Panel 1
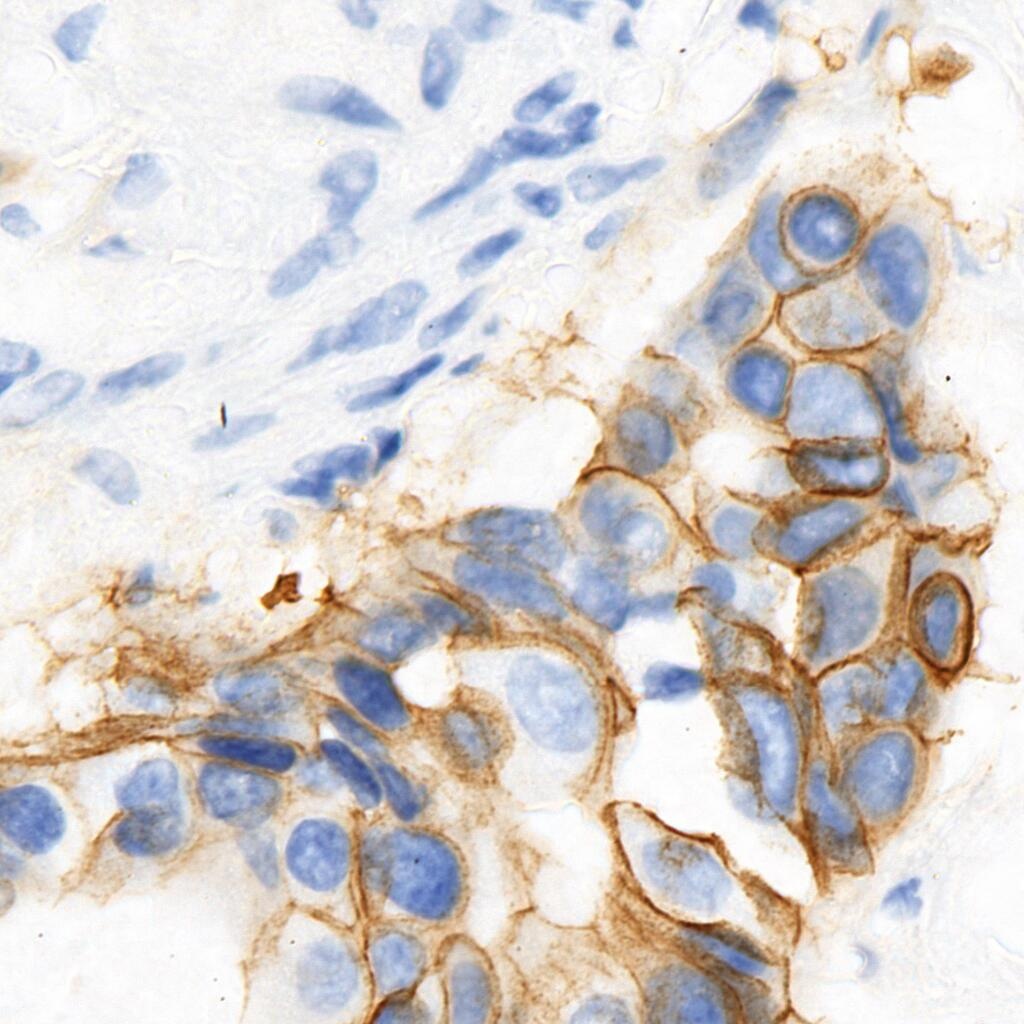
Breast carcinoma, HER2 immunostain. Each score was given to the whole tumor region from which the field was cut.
The region scores 2+, a score defined as weak to moderate circumferential membrane staining in over 10% of tumor cells. The result is equivocal.
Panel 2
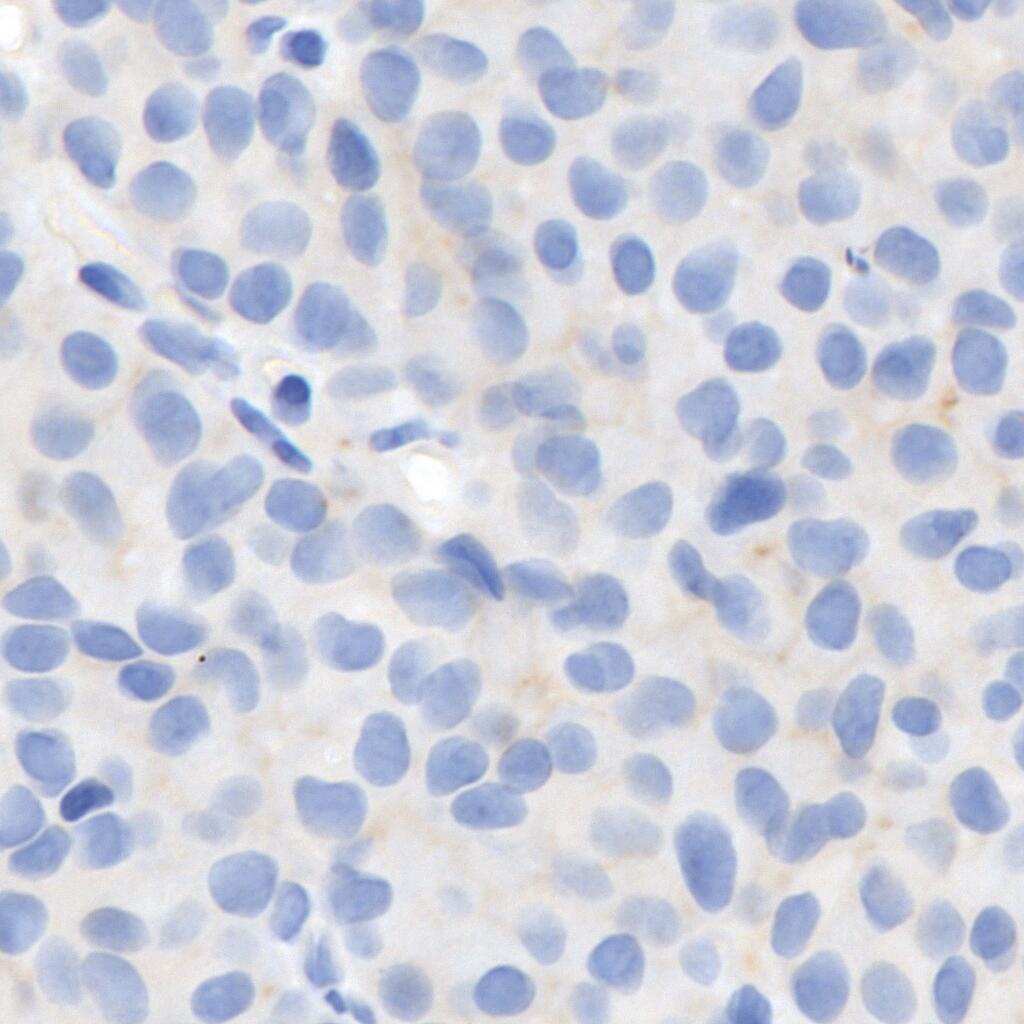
The region is negative for HER2 by immunohistochemistry (score 0).
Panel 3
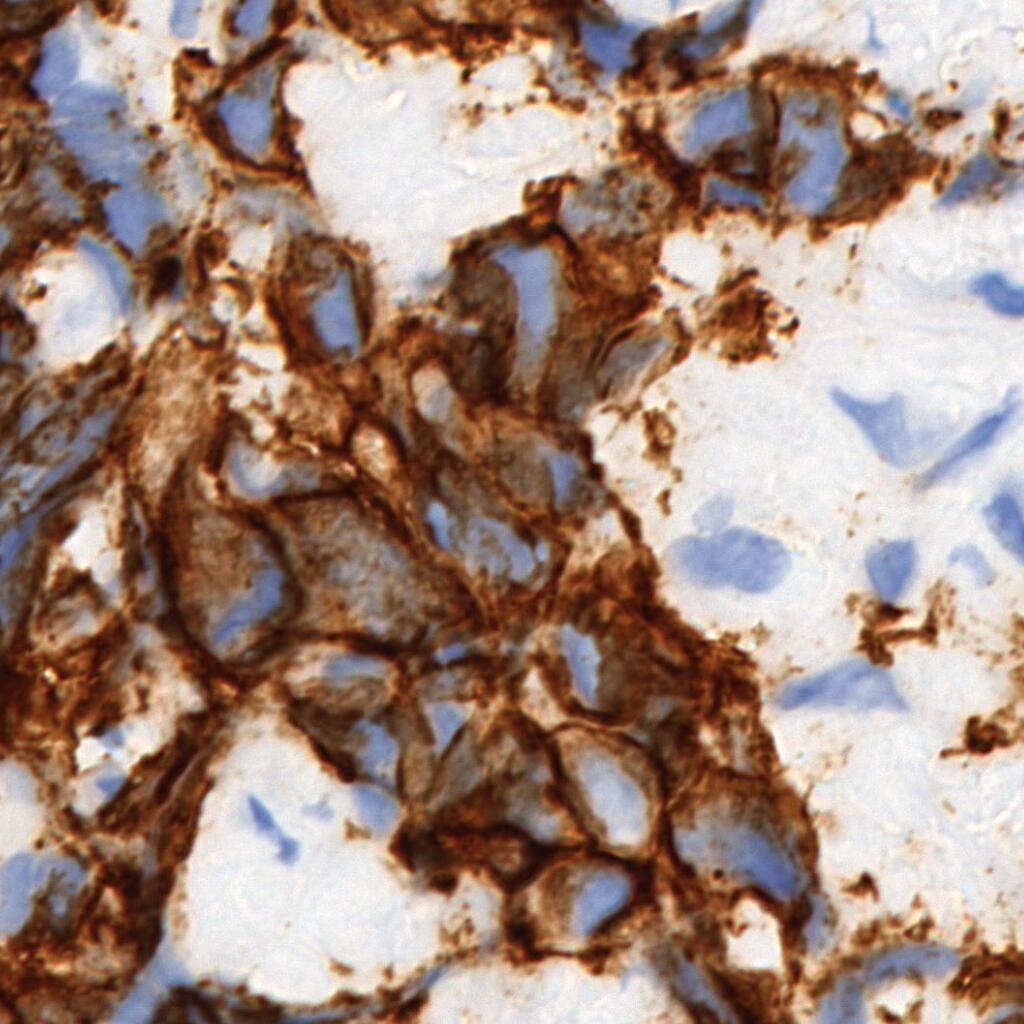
Region's HER2 IHC score: 3+, positive. This score means intense, complete circumferential membrane staining in over 10% of tumor cells.
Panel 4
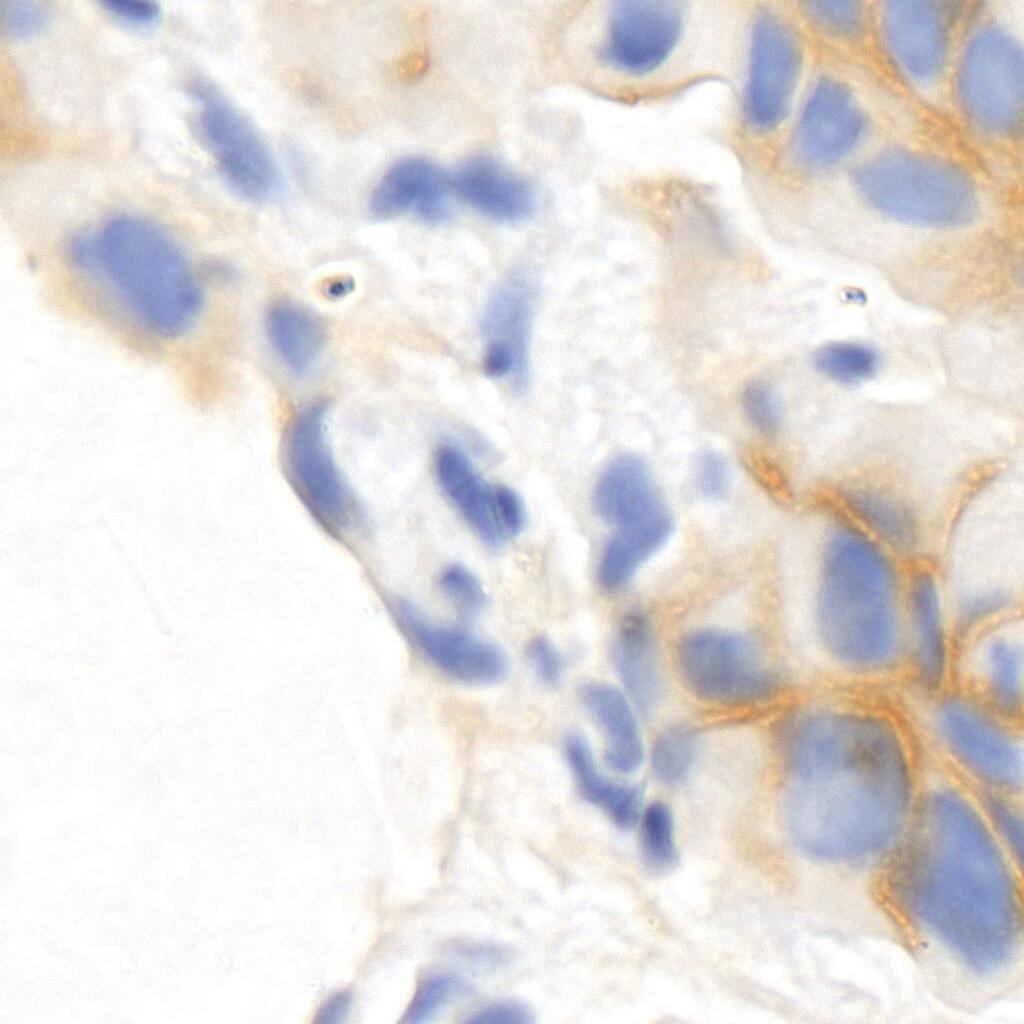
IHC score of the tumor region: 2+ (equivocal).